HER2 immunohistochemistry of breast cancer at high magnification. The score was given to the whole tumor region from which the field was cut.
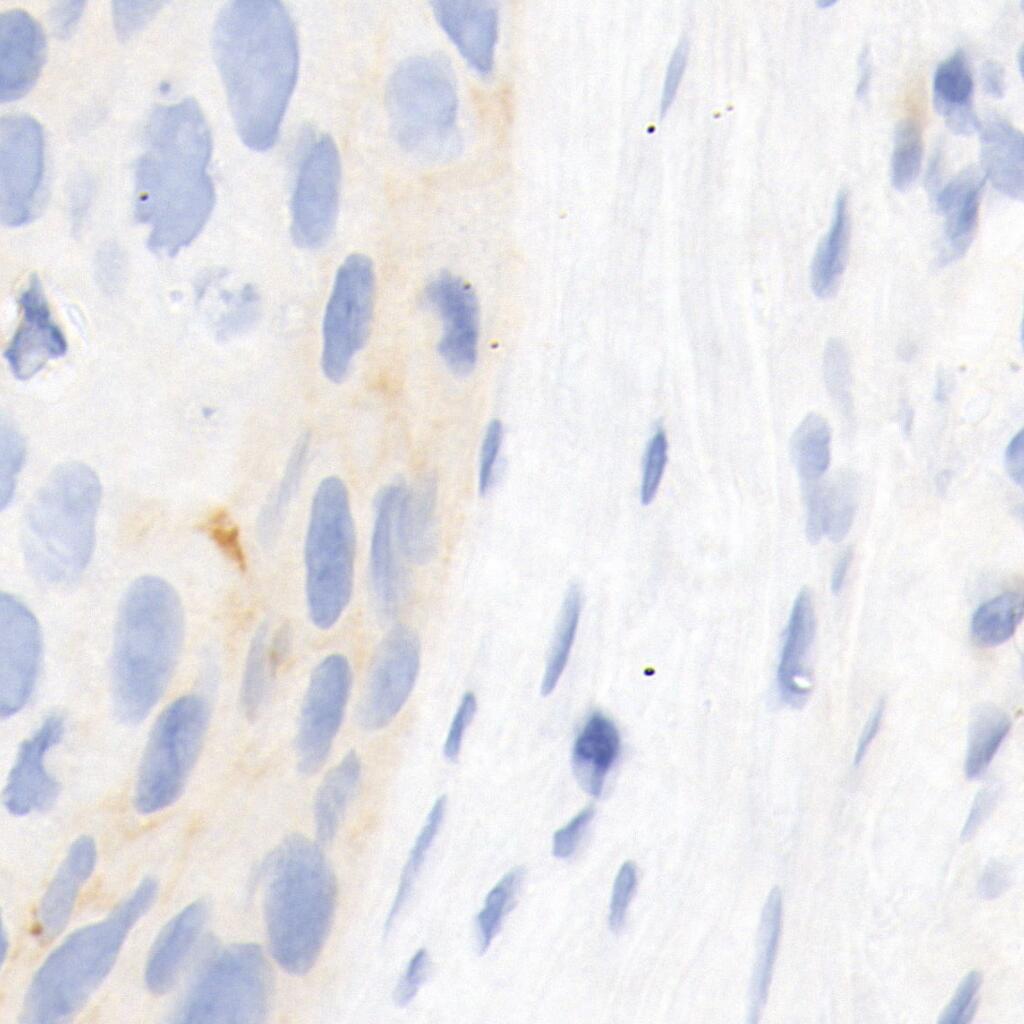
IHC score of the tumor region: 0
Interpretation: negative